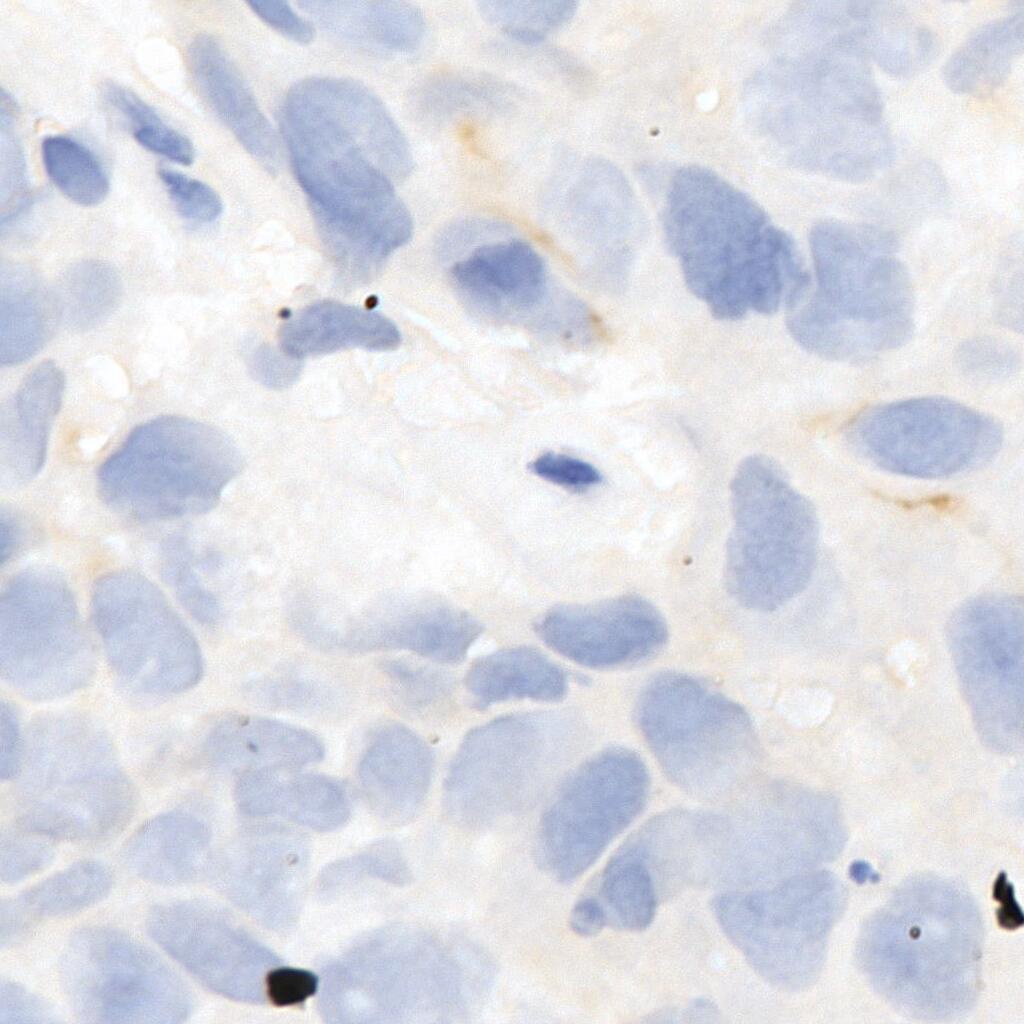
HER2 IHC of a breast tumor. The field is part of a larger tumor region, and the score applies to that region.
HER2 score of the region: 0
Interpretation: negative